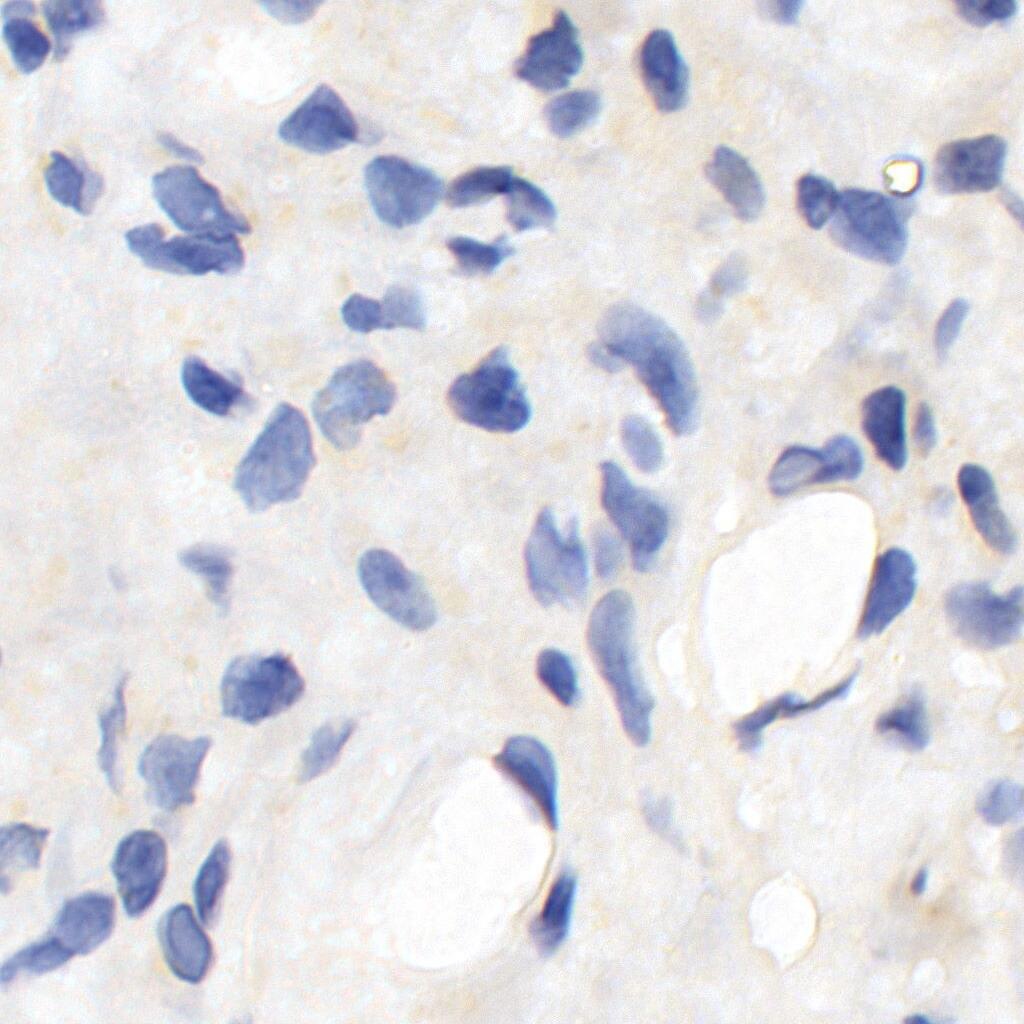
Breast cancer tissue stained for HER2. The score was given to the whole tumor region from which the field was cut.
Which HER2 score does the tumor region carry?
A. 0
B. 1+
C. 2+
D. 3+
A. 0